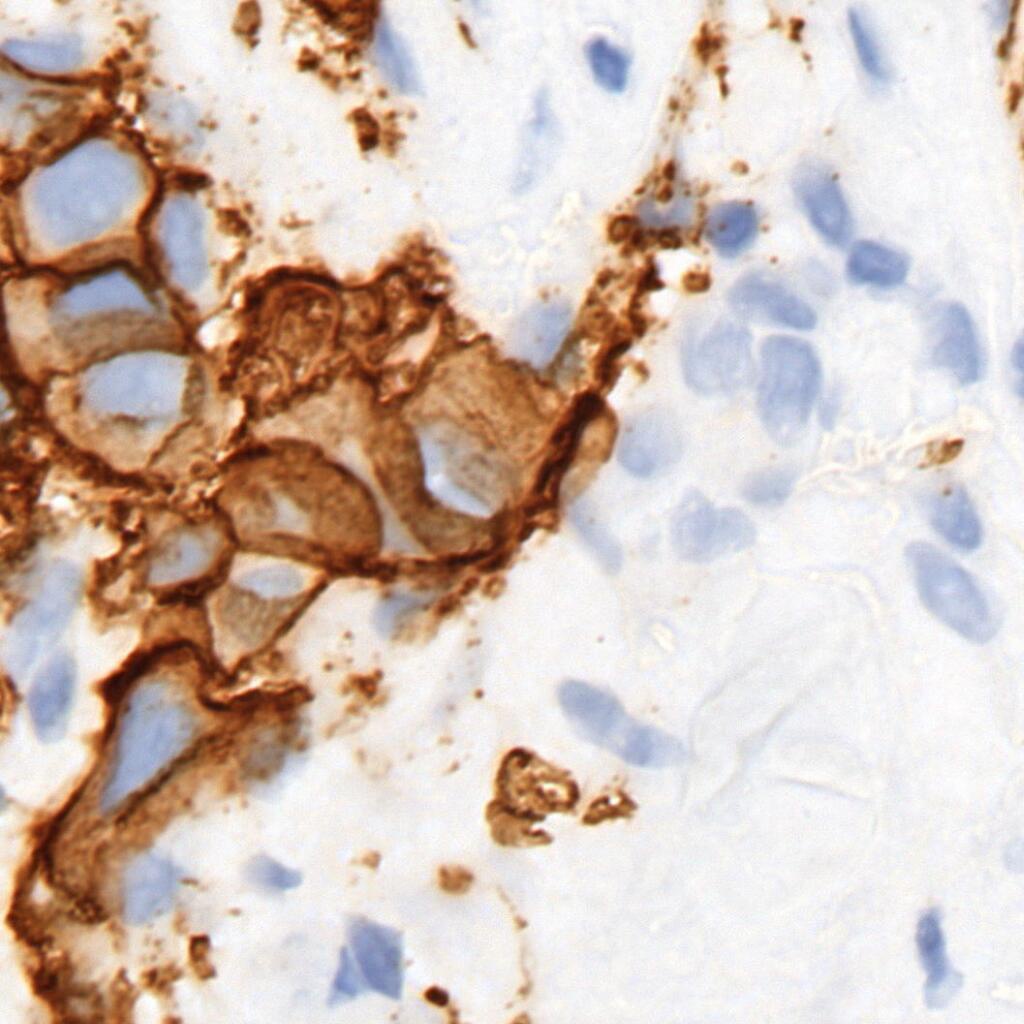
Breast cancer tissue stained for HER2.
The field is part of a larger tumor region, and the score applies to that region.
The region is positive for HER2 by immunohistochemistry (score 3+).